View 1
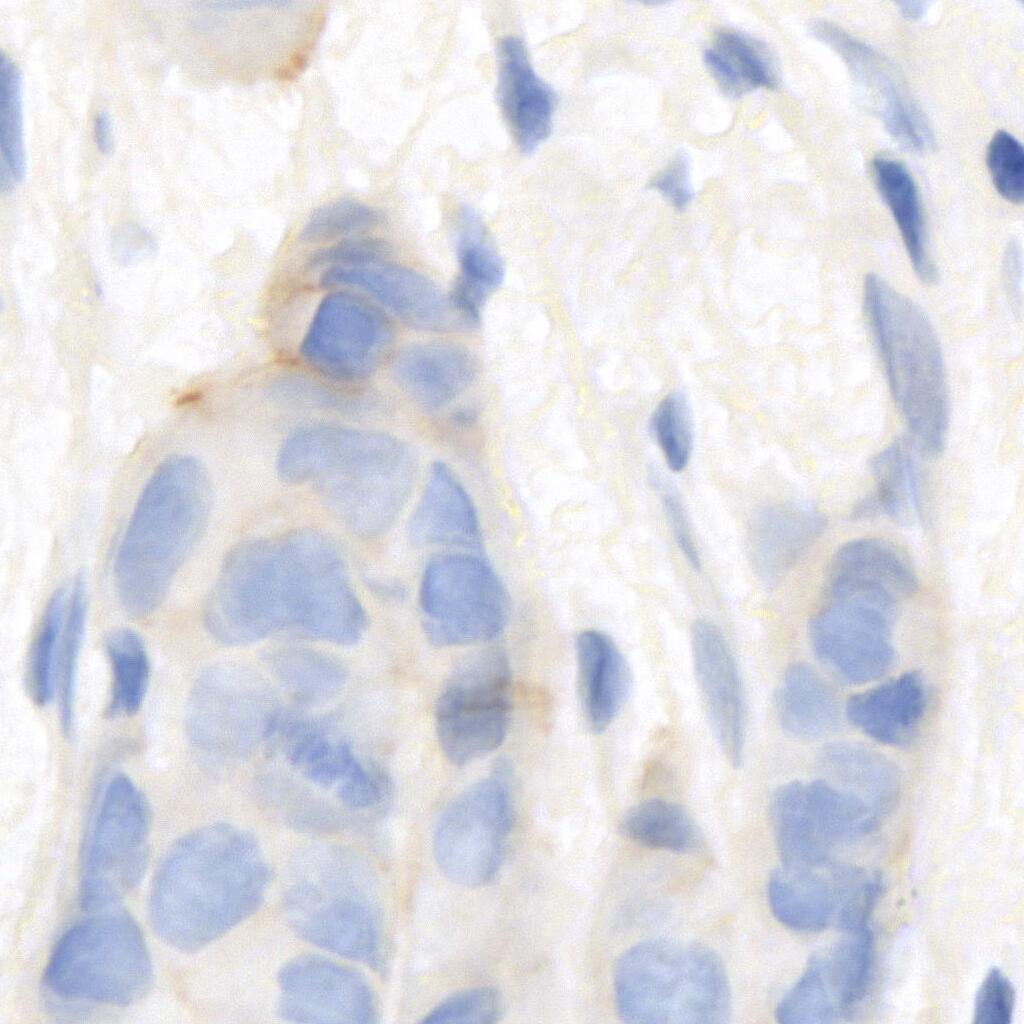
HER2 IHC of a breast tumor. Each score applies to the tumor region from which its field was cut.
{"region_her2_ihc_score": "1+", "interpretation": "negative"}
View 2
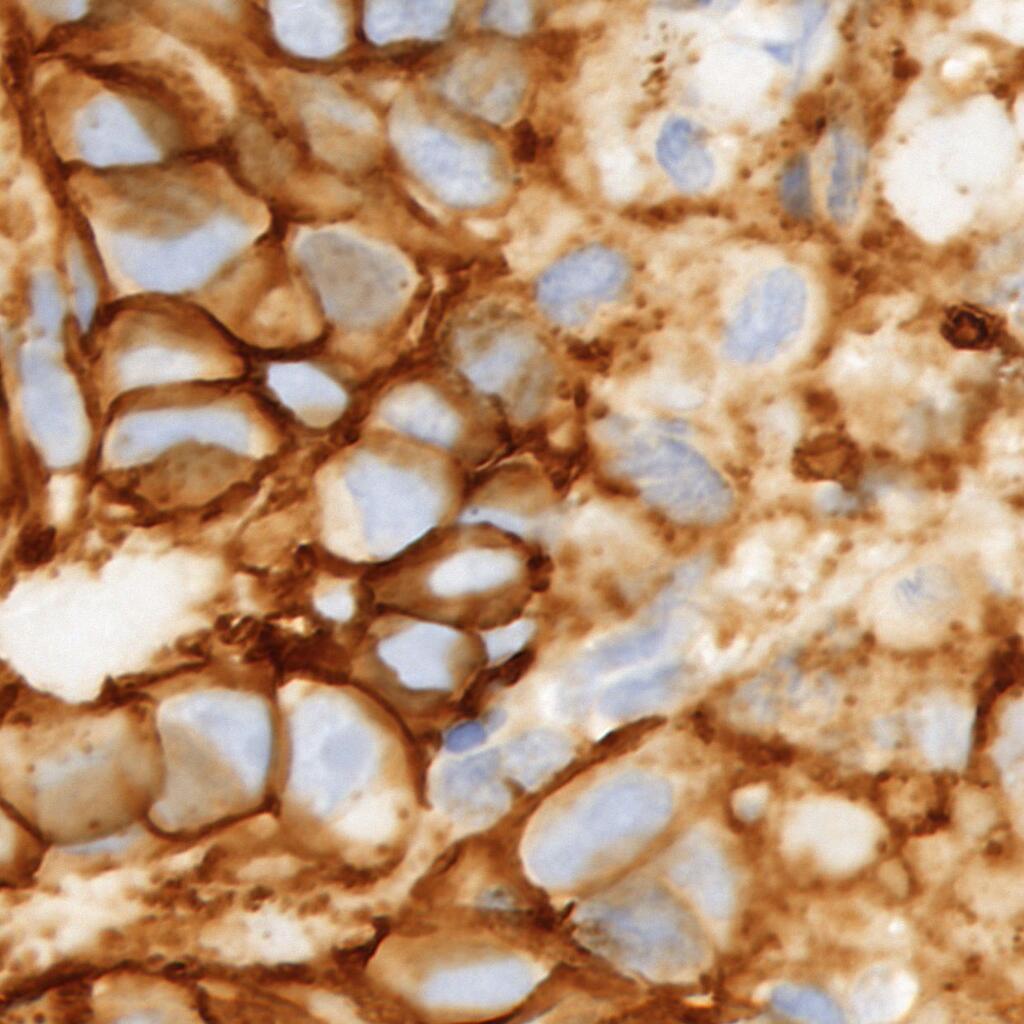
{"region_her2_score": "3+", "interpretation": "positive"}